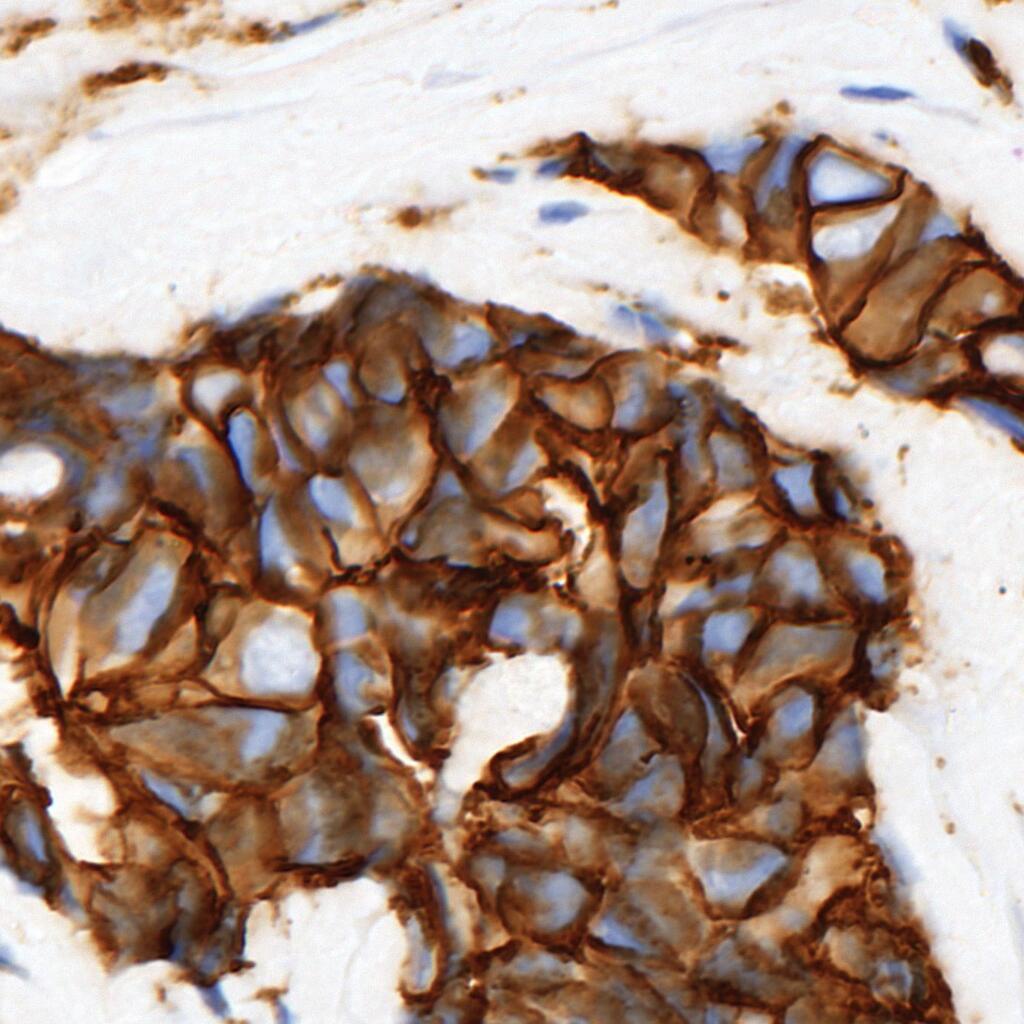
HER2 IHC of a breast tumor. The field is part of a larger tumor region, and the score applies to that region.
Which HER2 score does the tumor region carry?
HER2 score of the region: 3+, positive. This score means intense, complete circumferential membrane staining in over 10% of tumor cells.